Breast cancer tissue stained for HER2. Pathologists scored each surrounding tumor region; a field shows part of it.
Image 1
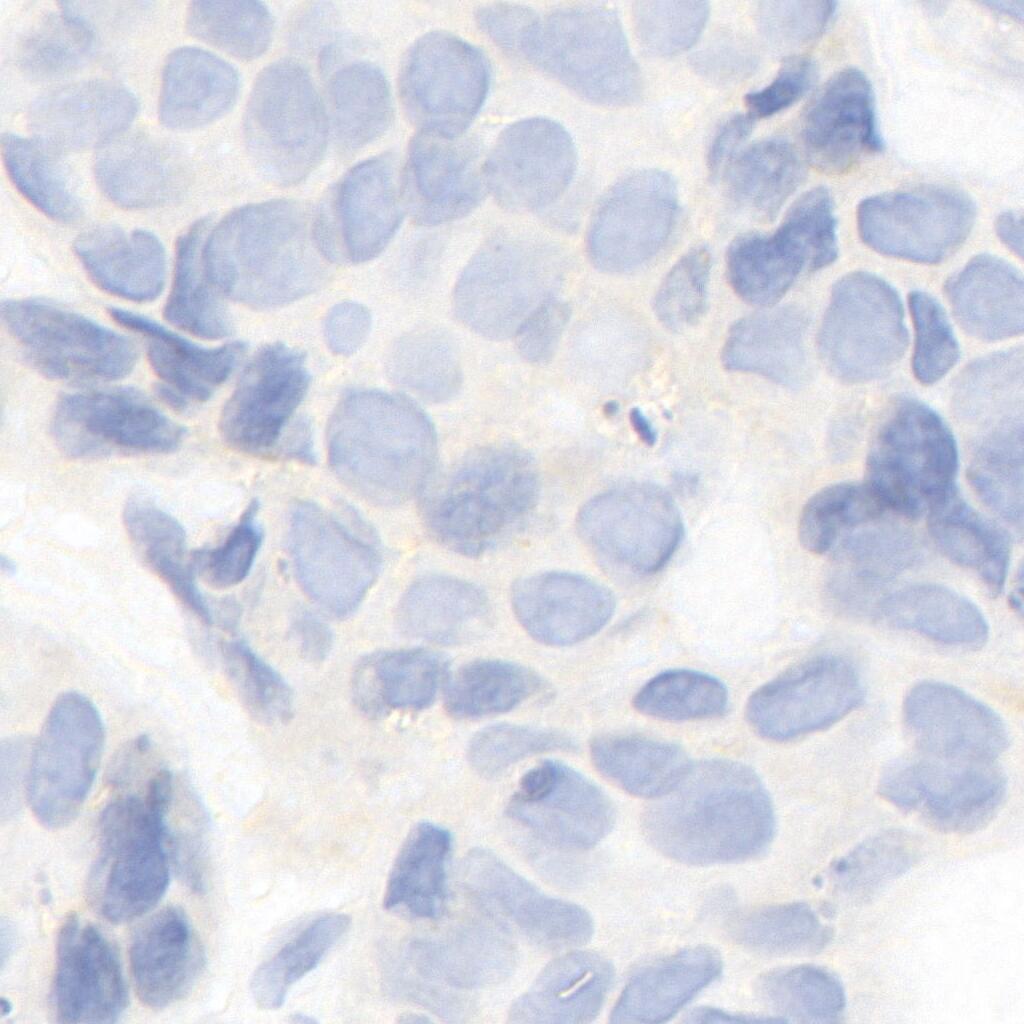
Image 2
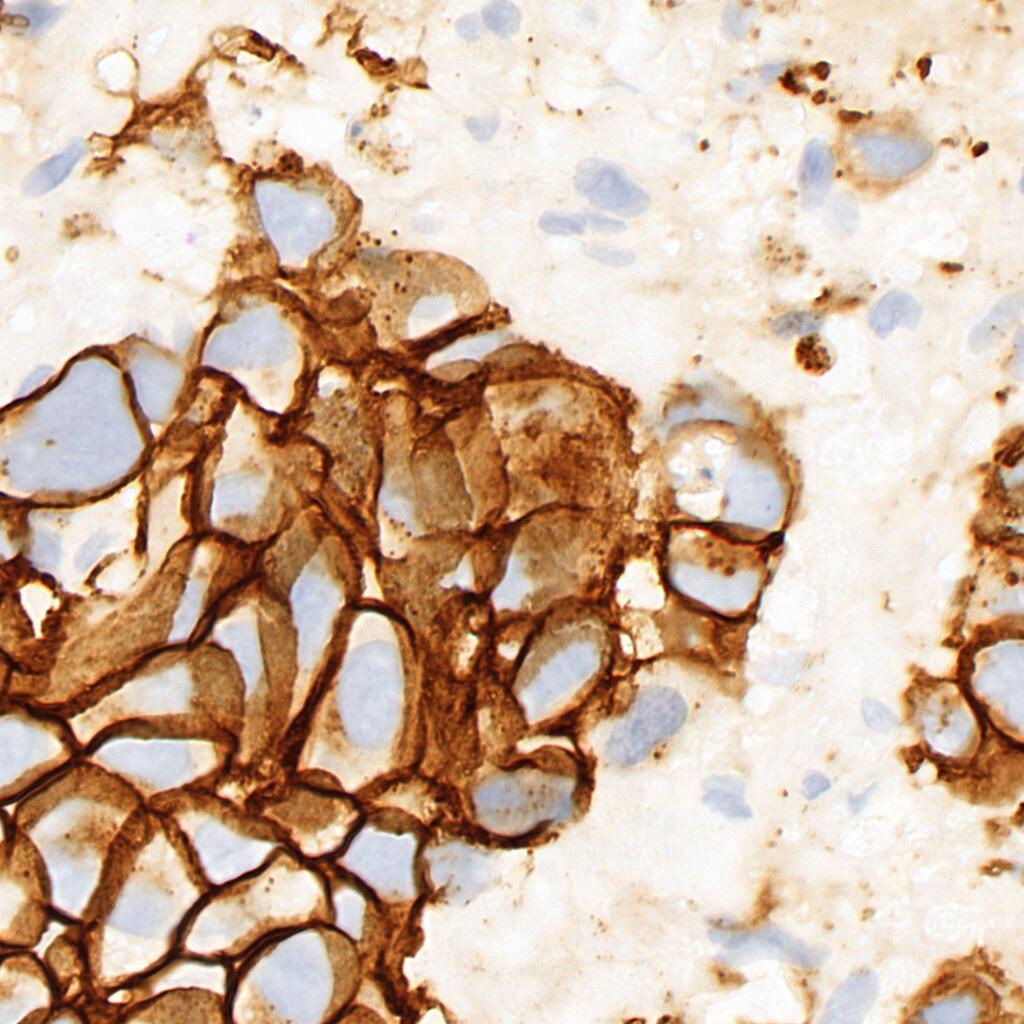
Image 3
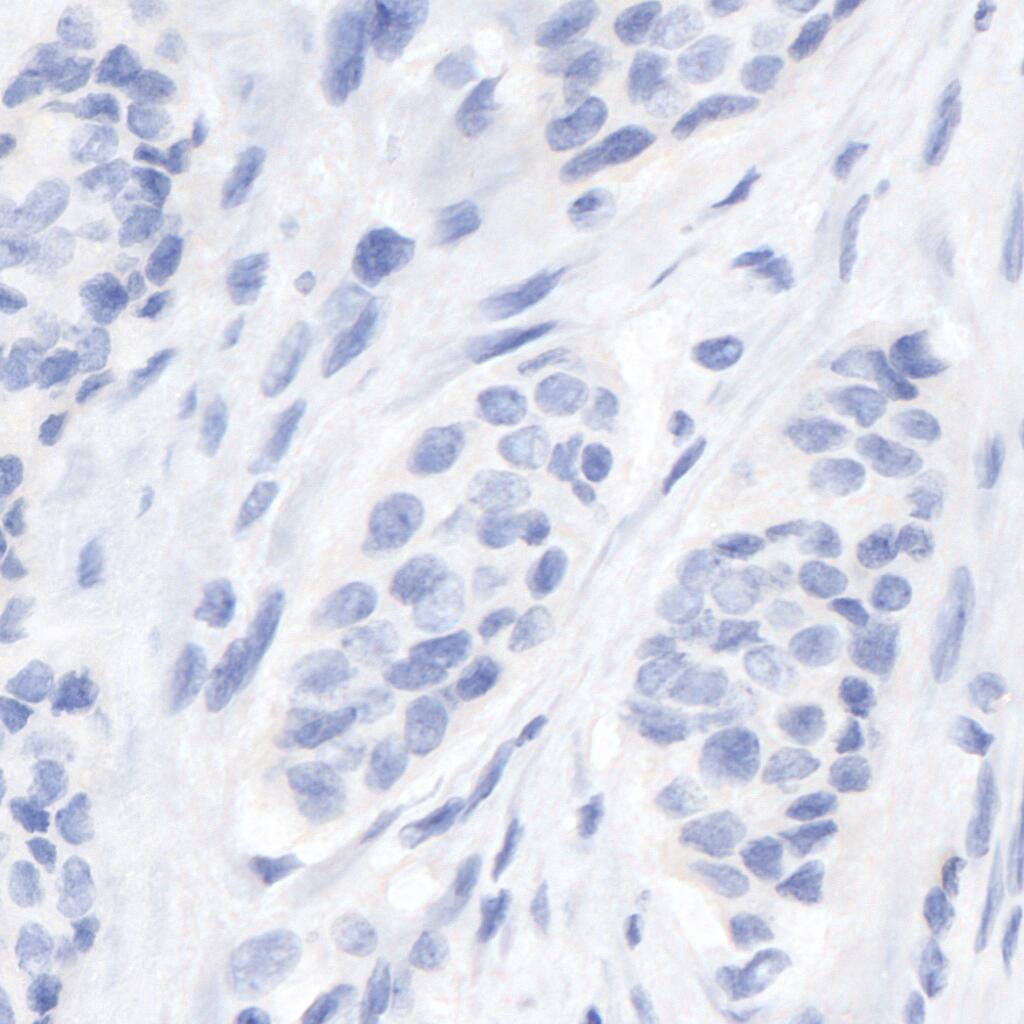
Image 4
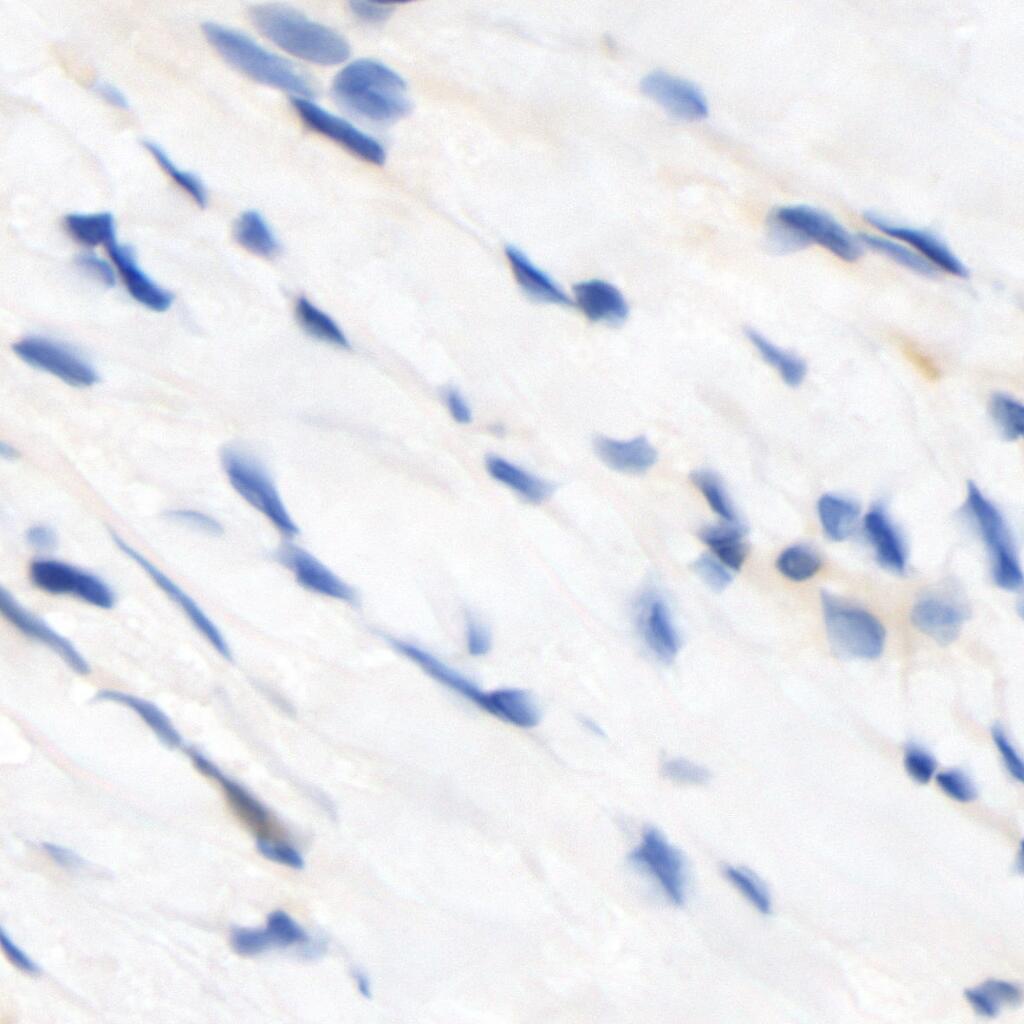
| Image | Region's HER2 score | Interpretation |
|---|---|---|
| 1 | 0 | negative |
| 2 | 3+ | positive |
| 3 | 0 | negative |
| 4 | 0 | negative |